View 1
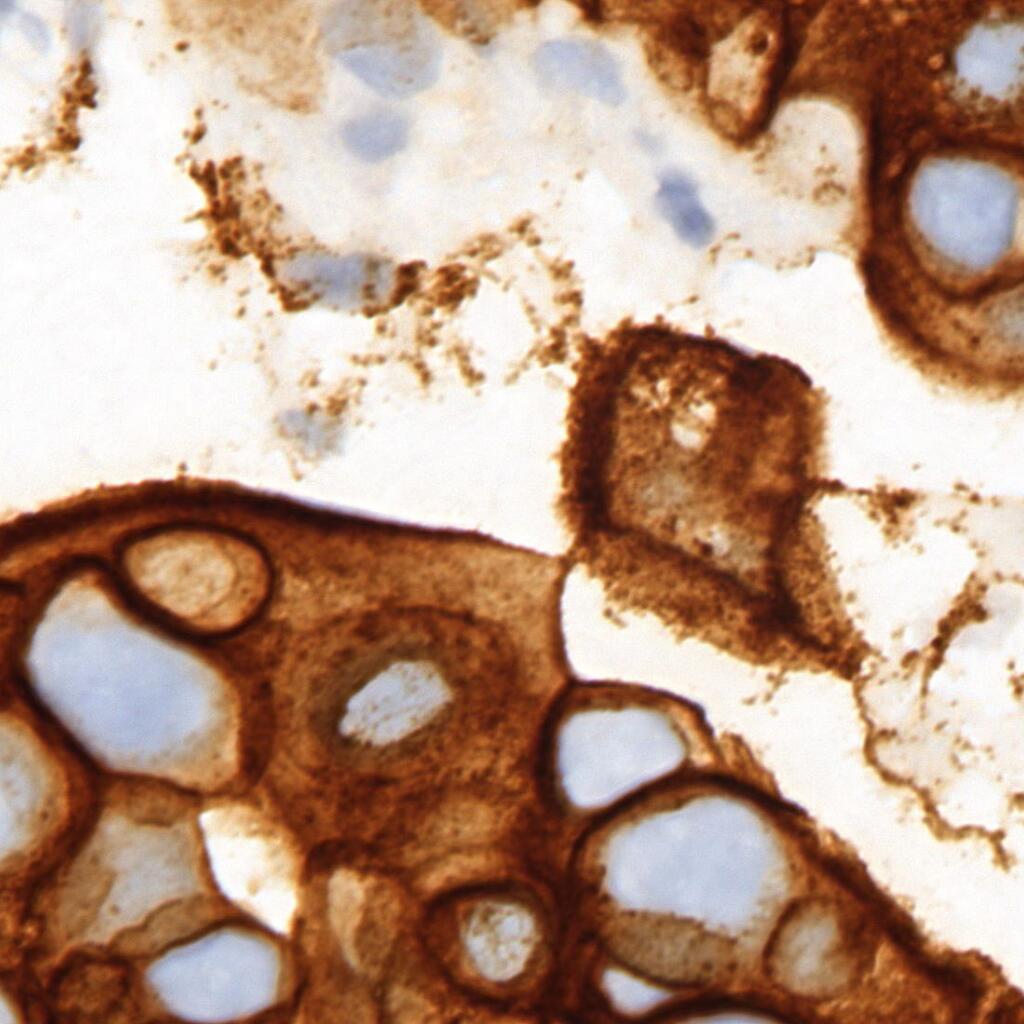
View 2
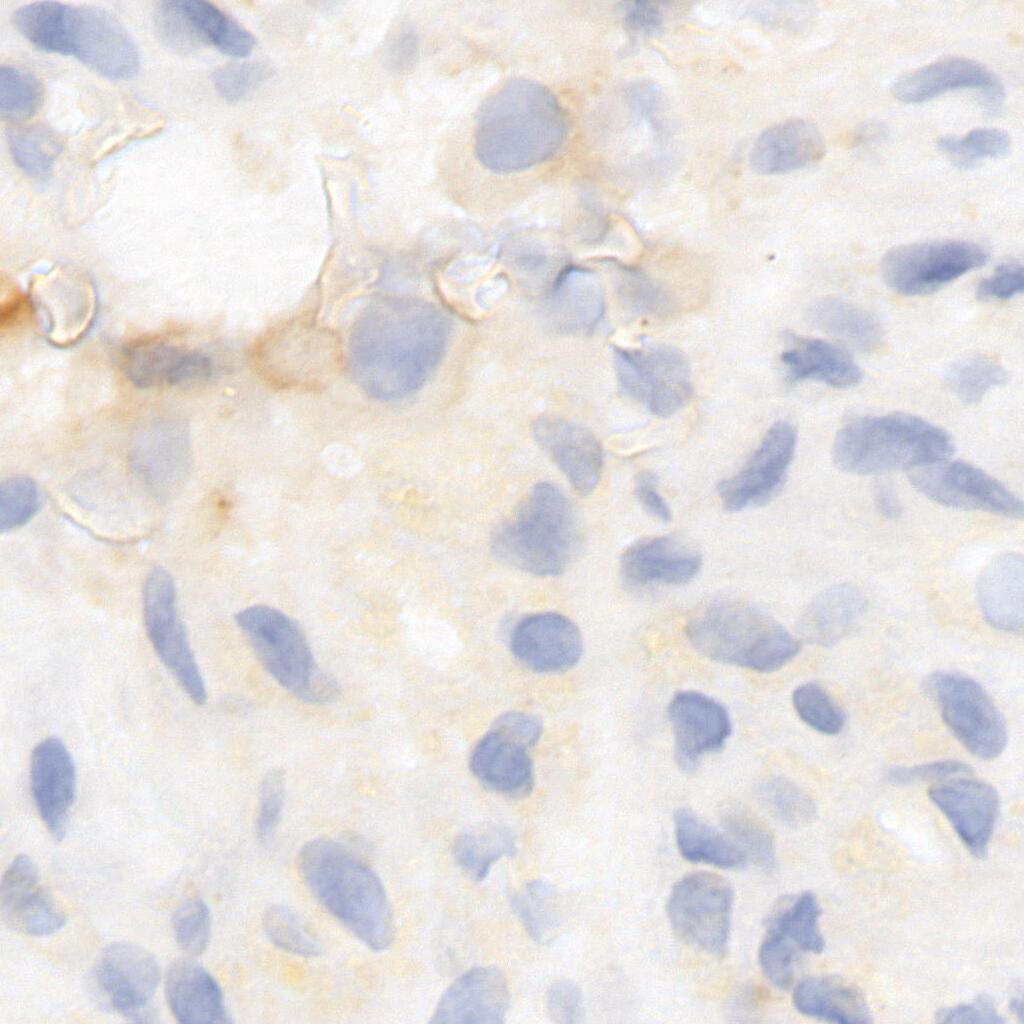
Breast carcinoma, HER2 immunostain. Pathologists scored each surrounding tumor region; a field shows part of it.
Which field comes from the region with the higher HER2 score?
The region of View 1 (3+) scores higher than the region of View 2 (1+).
View 1: positive.
View 2: negative.